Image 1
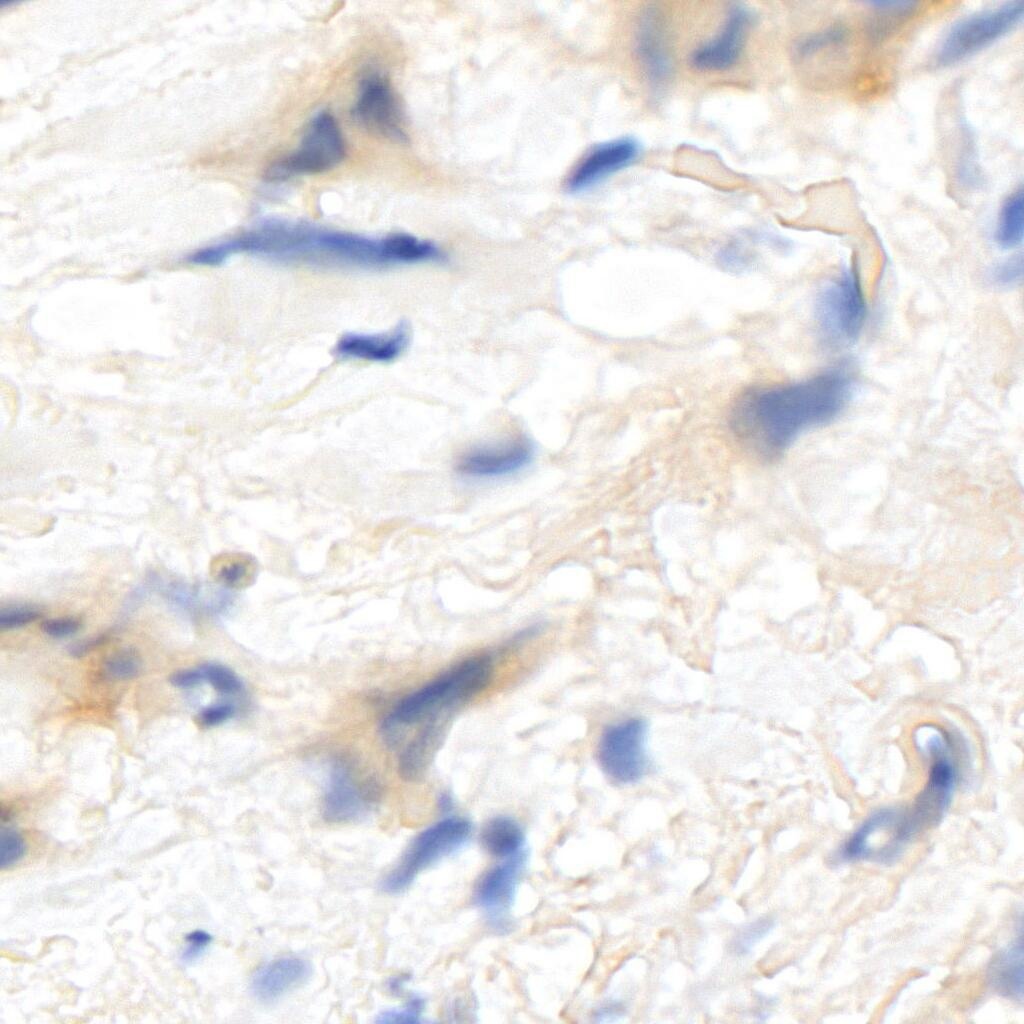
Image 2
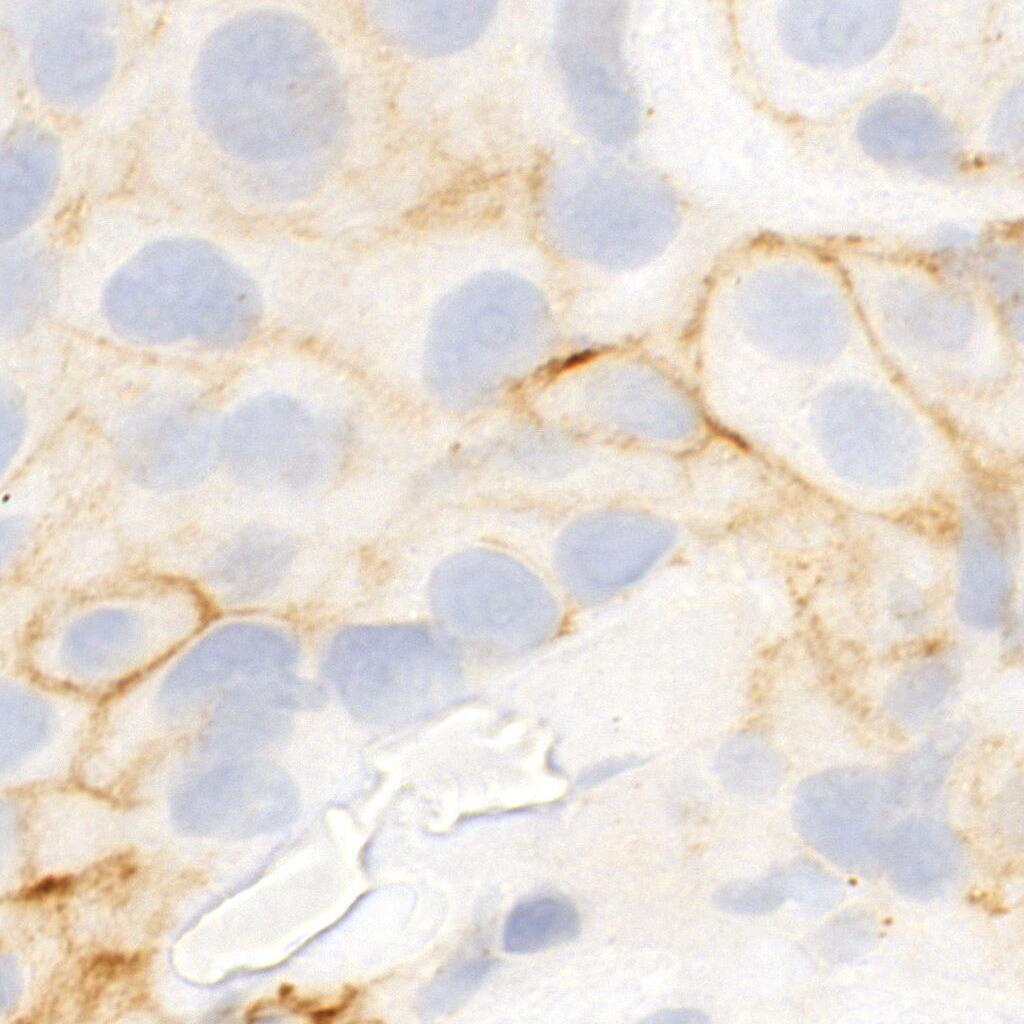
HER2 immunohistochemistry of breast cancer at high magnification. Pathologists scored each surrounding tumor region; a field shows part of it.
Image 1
{"region_her2_score": "0", "interpretation": "negative"}
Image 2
{"region_her2_score": "1+", "interpretation": "negative"}